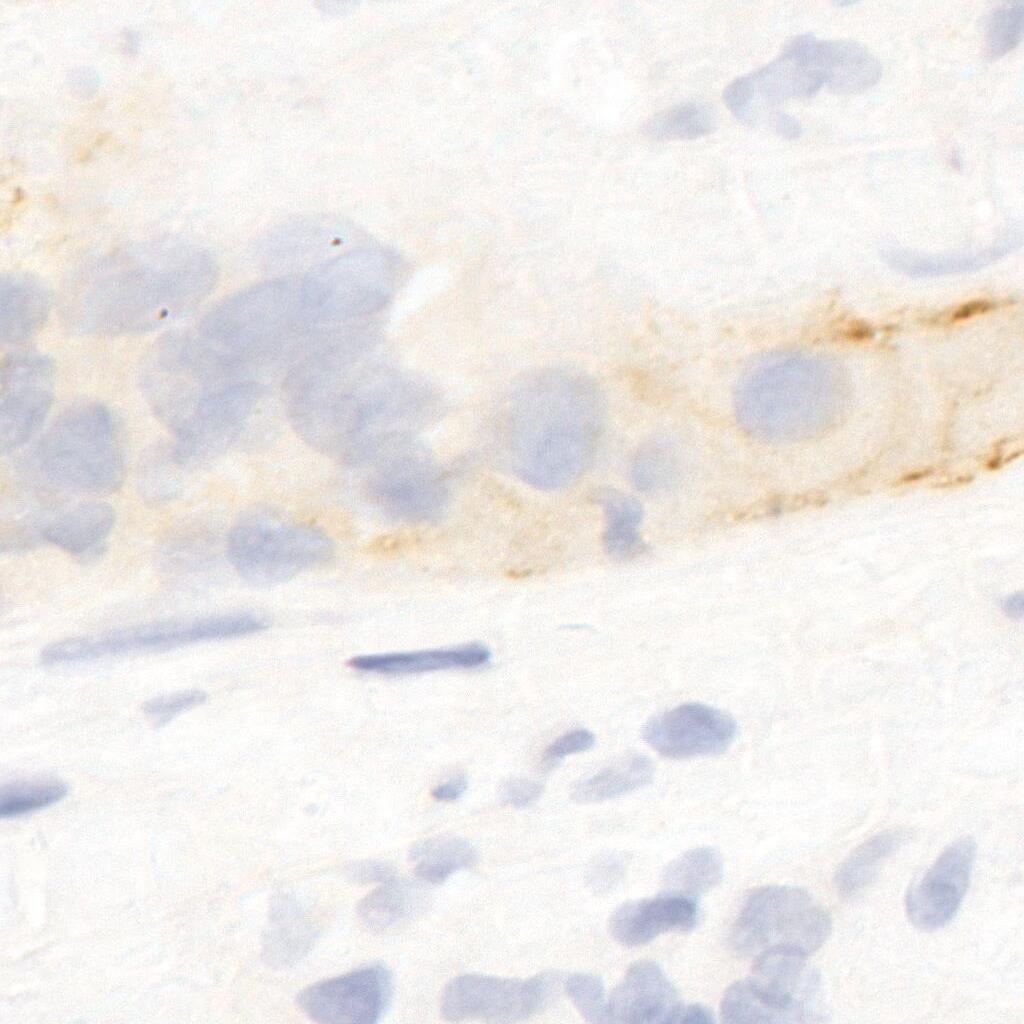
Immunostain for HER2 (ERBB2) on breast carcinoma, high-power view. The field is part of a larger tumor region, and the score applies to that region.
Region's HER2 IHC score: 1+
Interpretation: negative